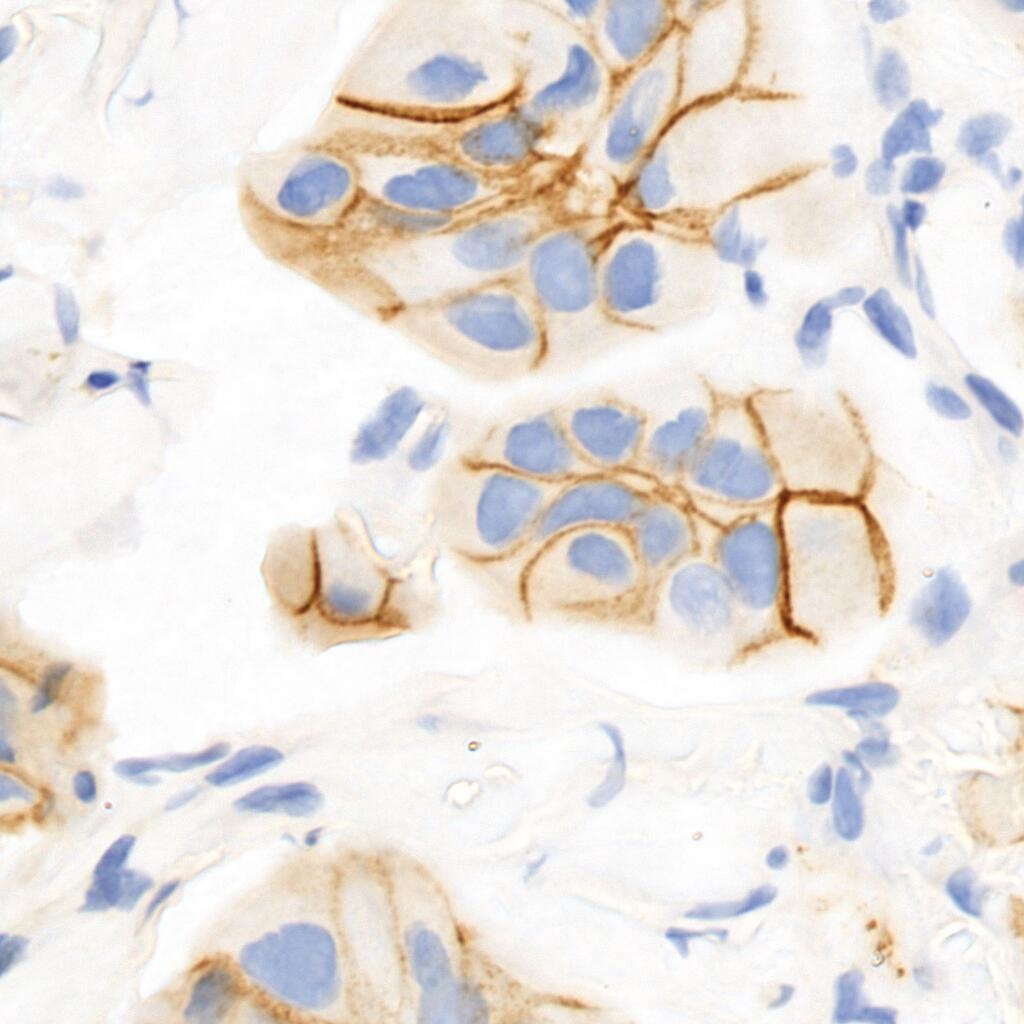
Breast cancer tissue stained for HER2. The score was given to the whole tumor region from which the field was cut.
IHC score of the tumor region: 2+
Interpretation: equivocal. In situ hybridization is needed.